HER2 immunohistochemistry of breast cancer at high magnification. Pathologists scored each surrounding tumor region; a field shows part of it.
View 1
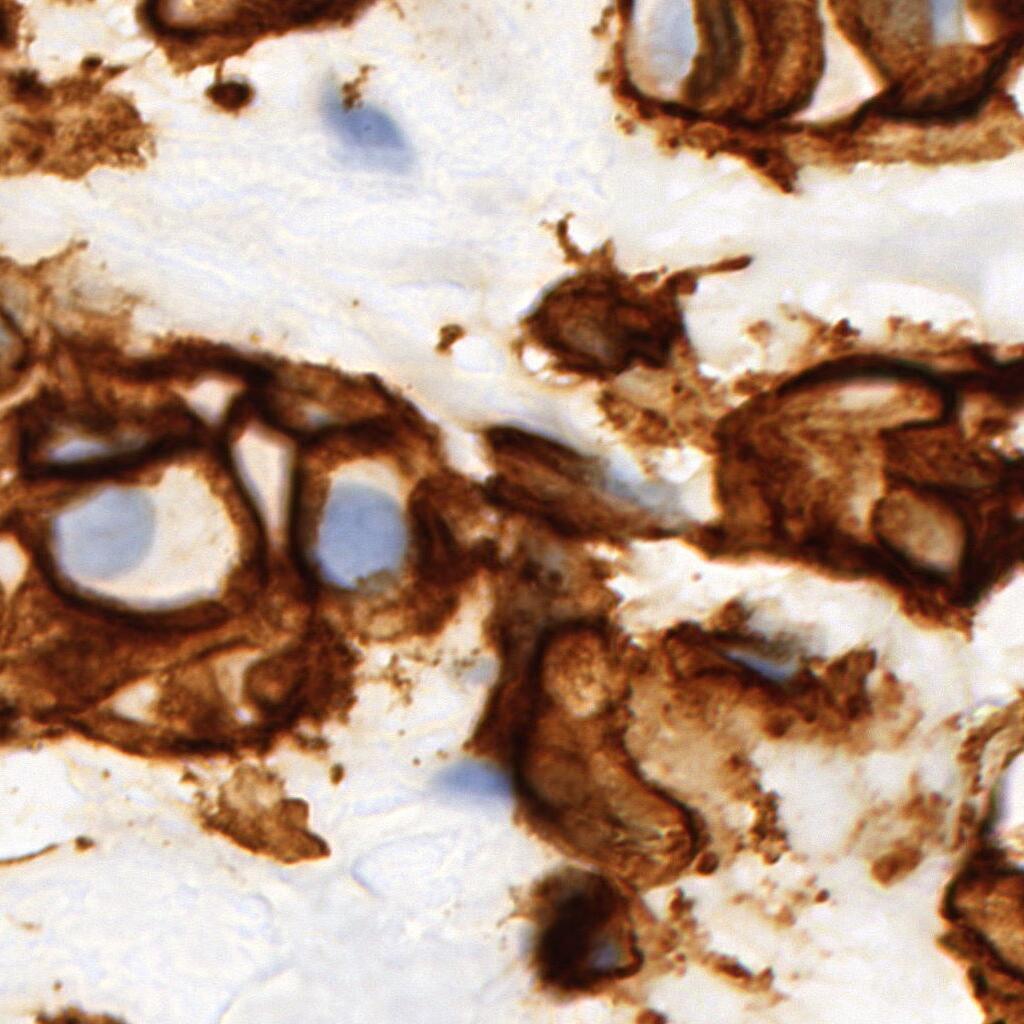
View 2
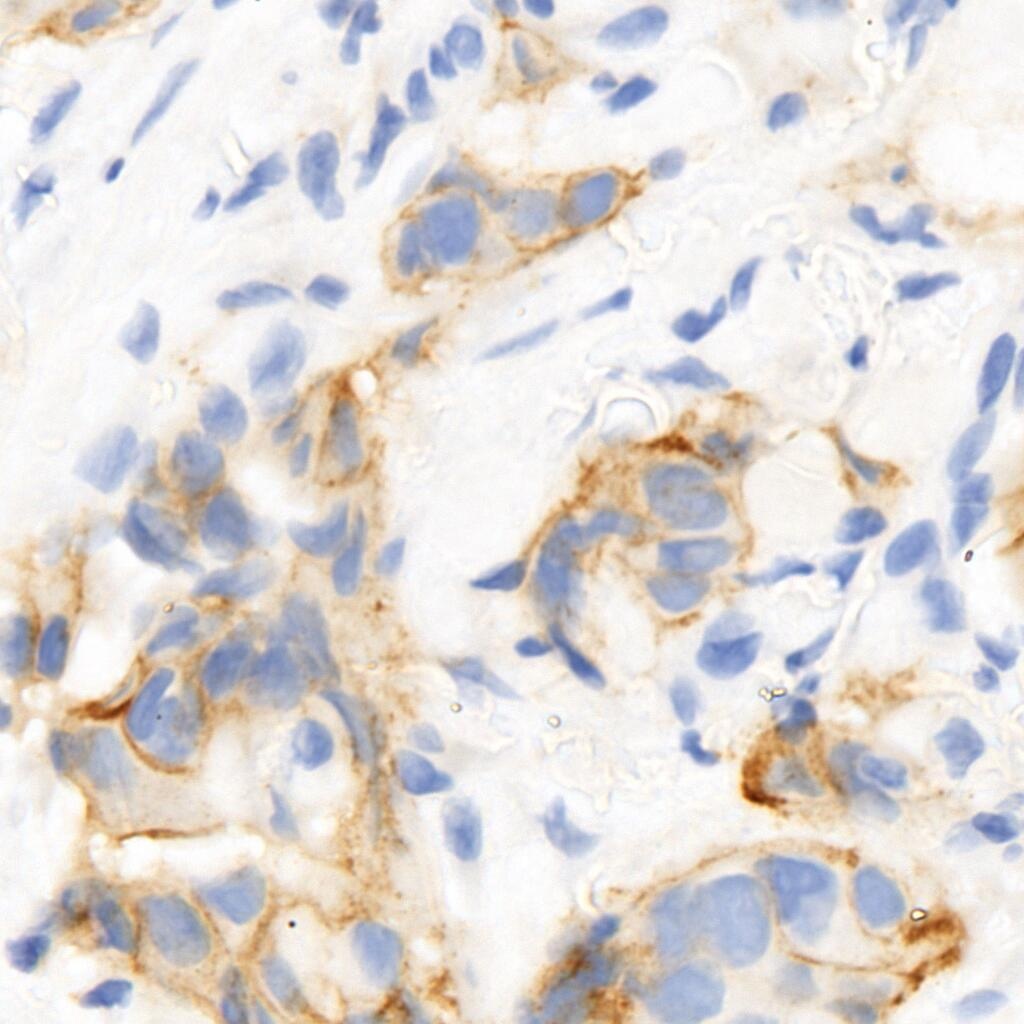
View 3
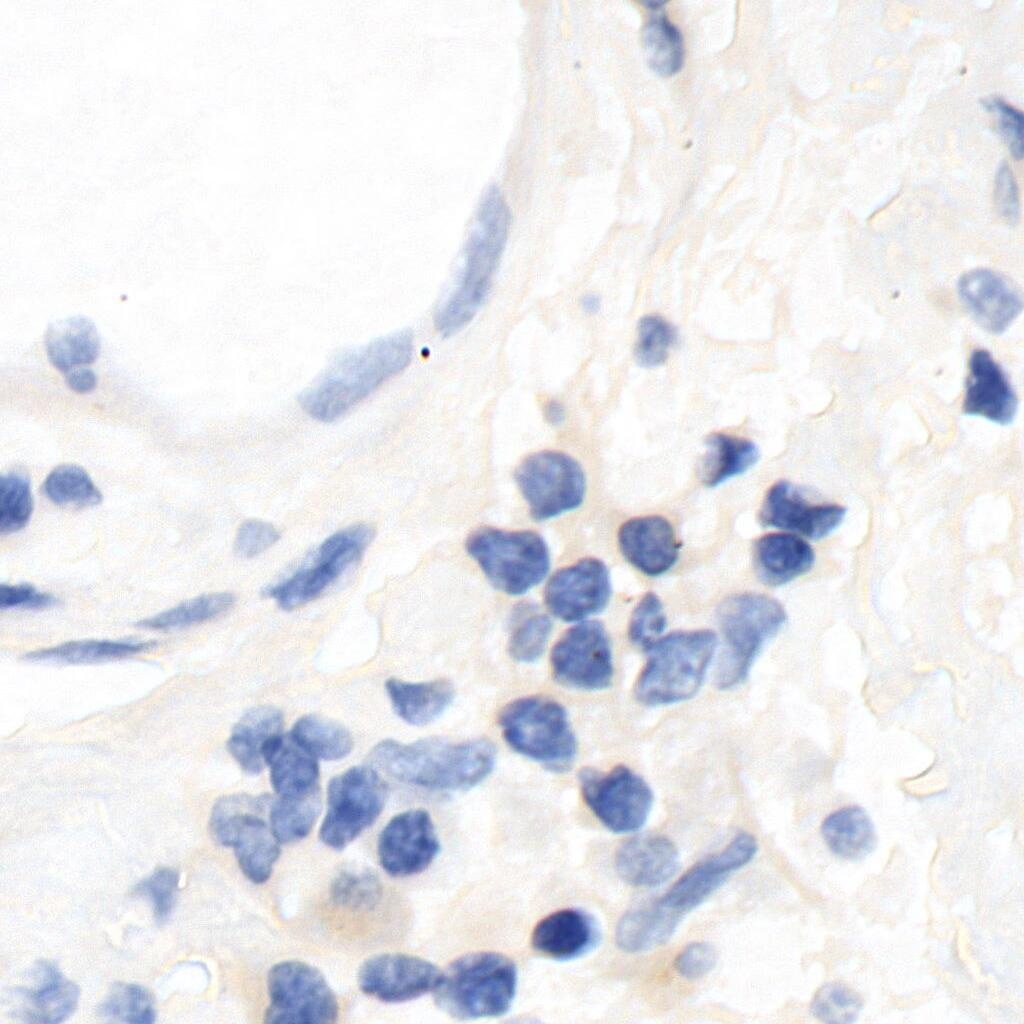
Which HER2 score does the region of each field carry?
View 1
The region is positive for HER2 by immunohistochemistry (score 3+). A patient's HER2 score is read over the whole tumor, not one field.
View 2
The region scores 2+, a score defined as weak to moderate complete membrane staining in more than 10% of tumor cells. The result is equivocal.
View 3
The region scores 0, which is negative.